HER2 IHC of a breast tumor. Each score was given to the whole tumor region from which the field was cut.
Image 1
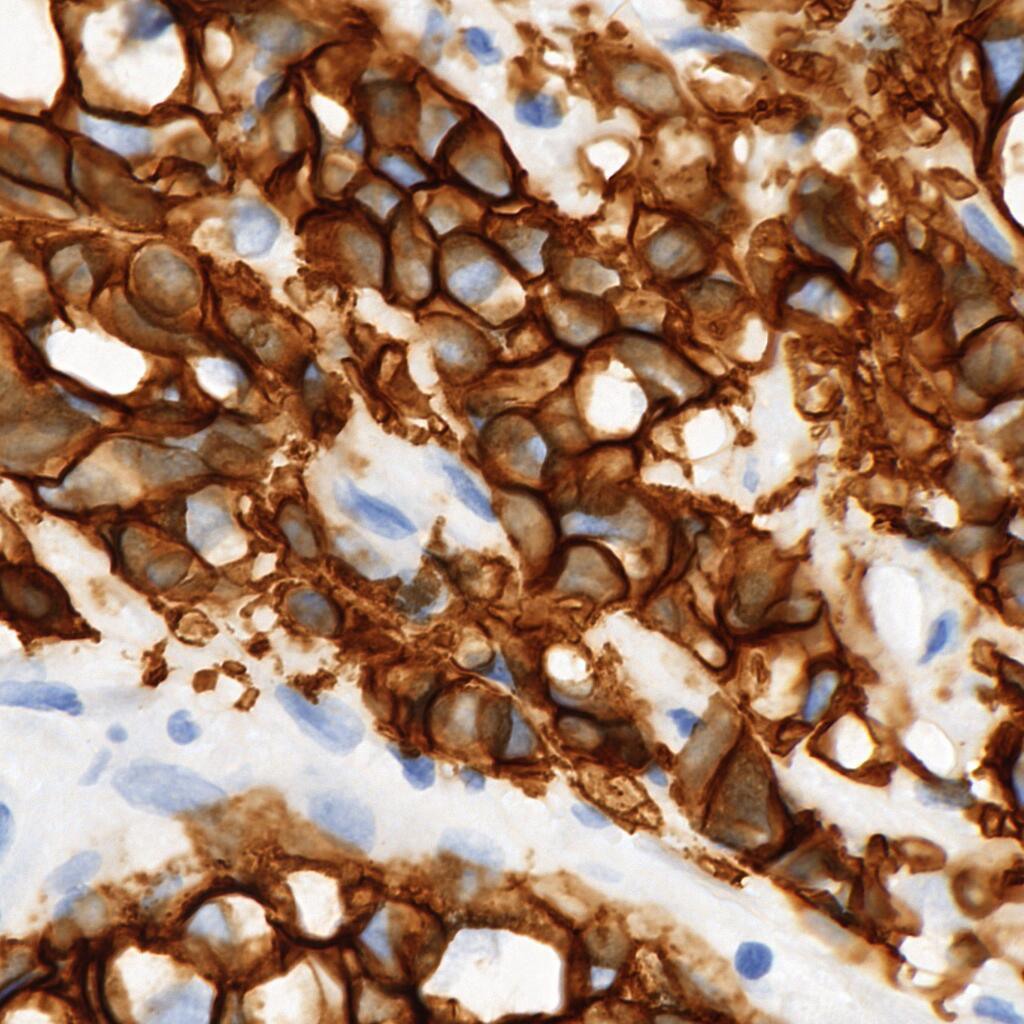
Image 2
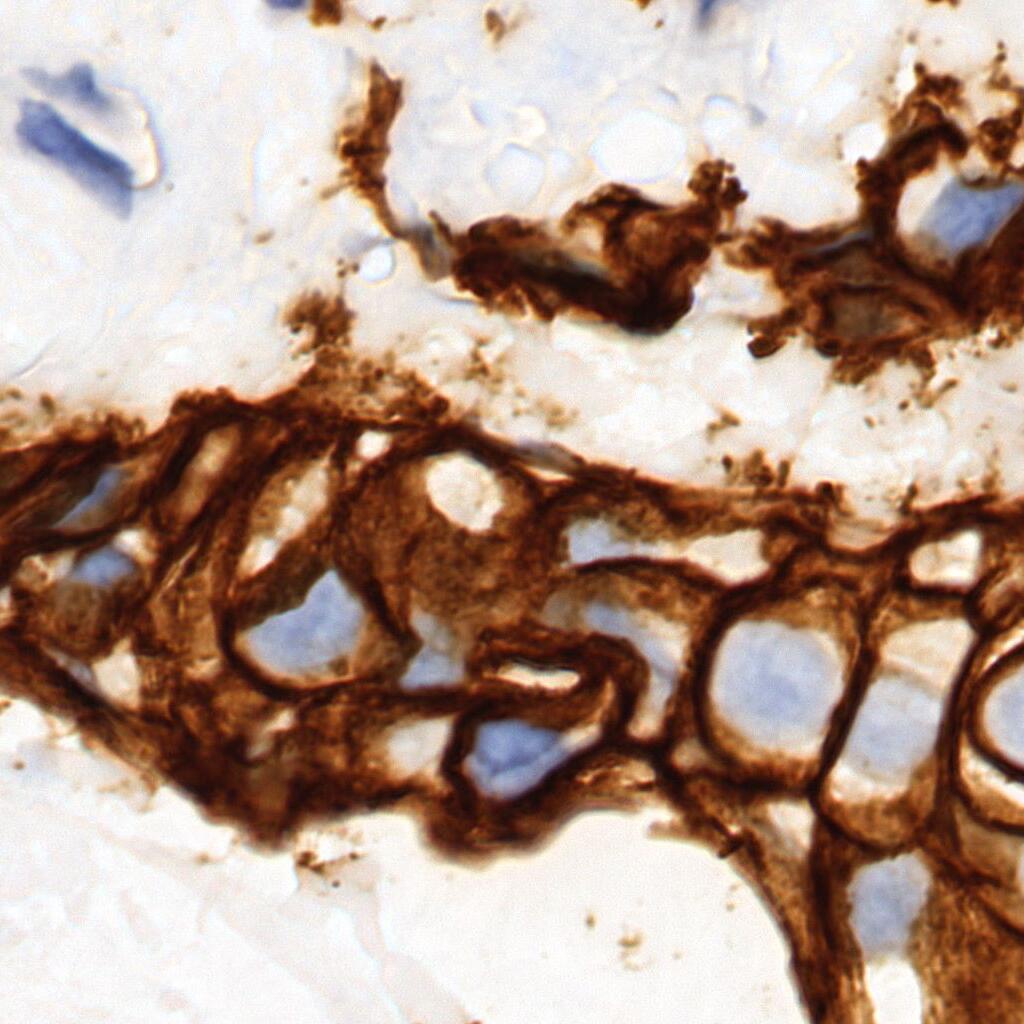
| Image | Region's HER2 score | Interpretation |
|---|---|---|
| 1 | 3+ | positive |
| 2 | 3+ | positive |